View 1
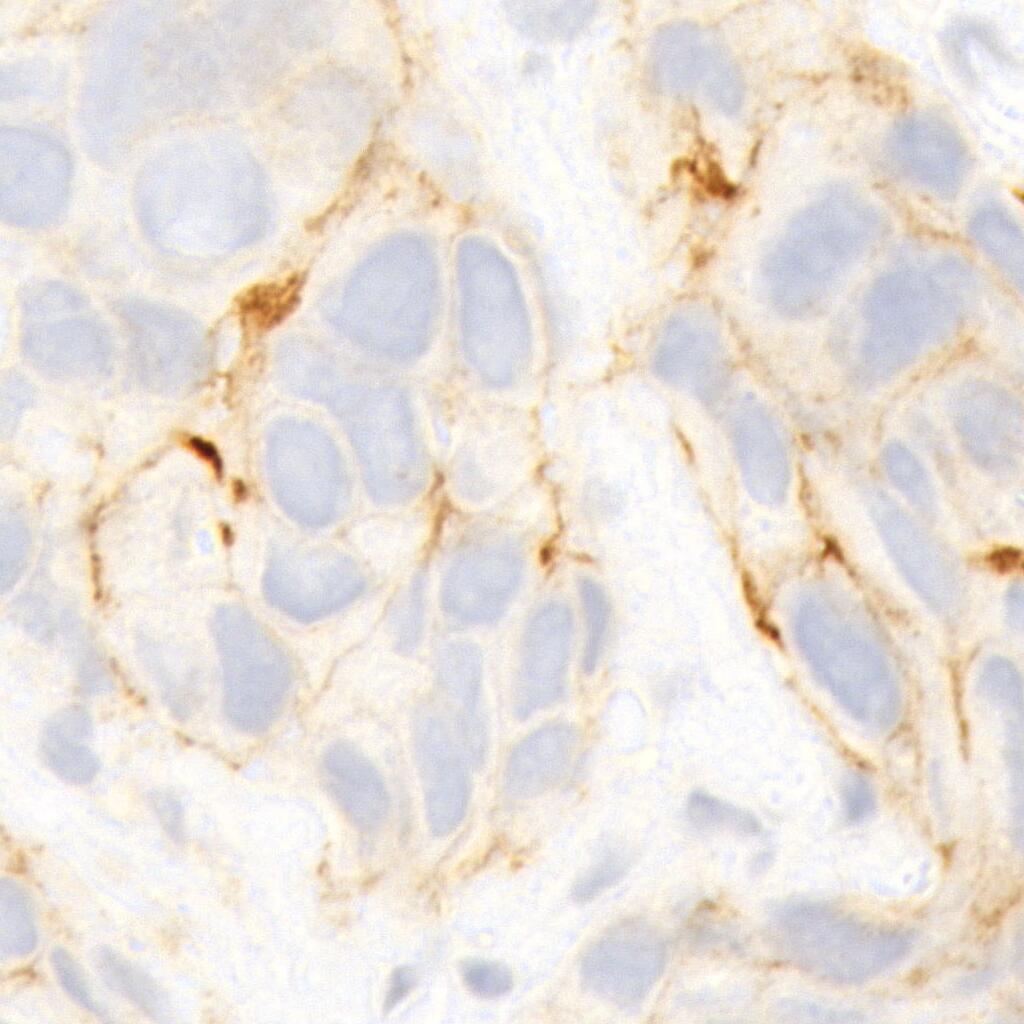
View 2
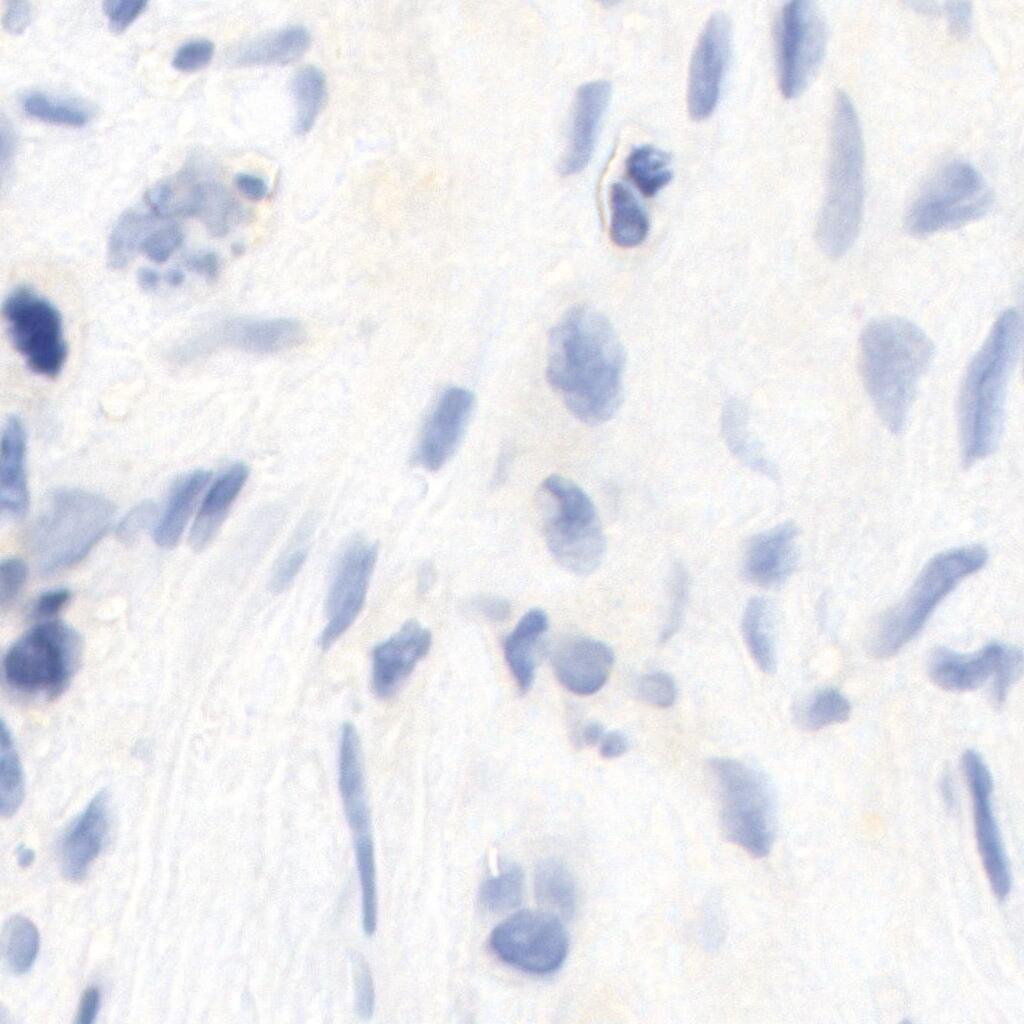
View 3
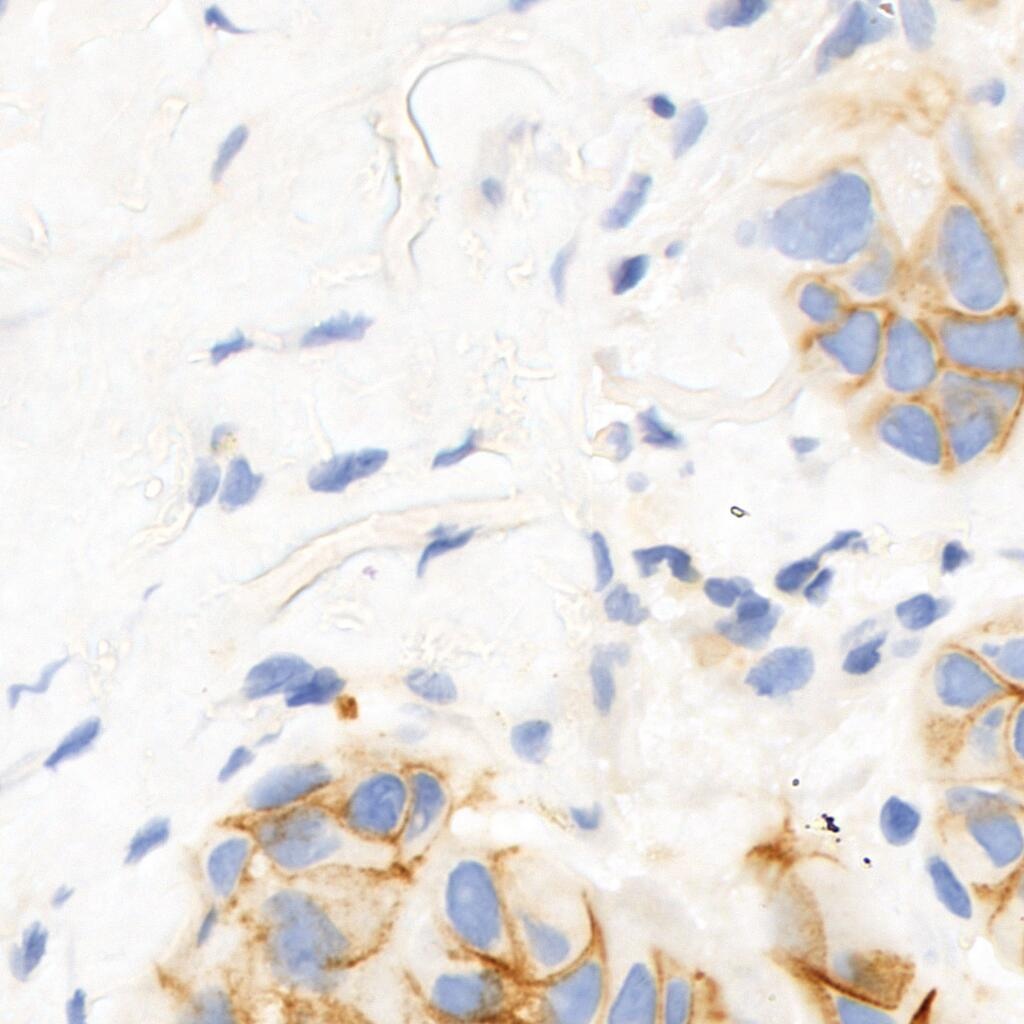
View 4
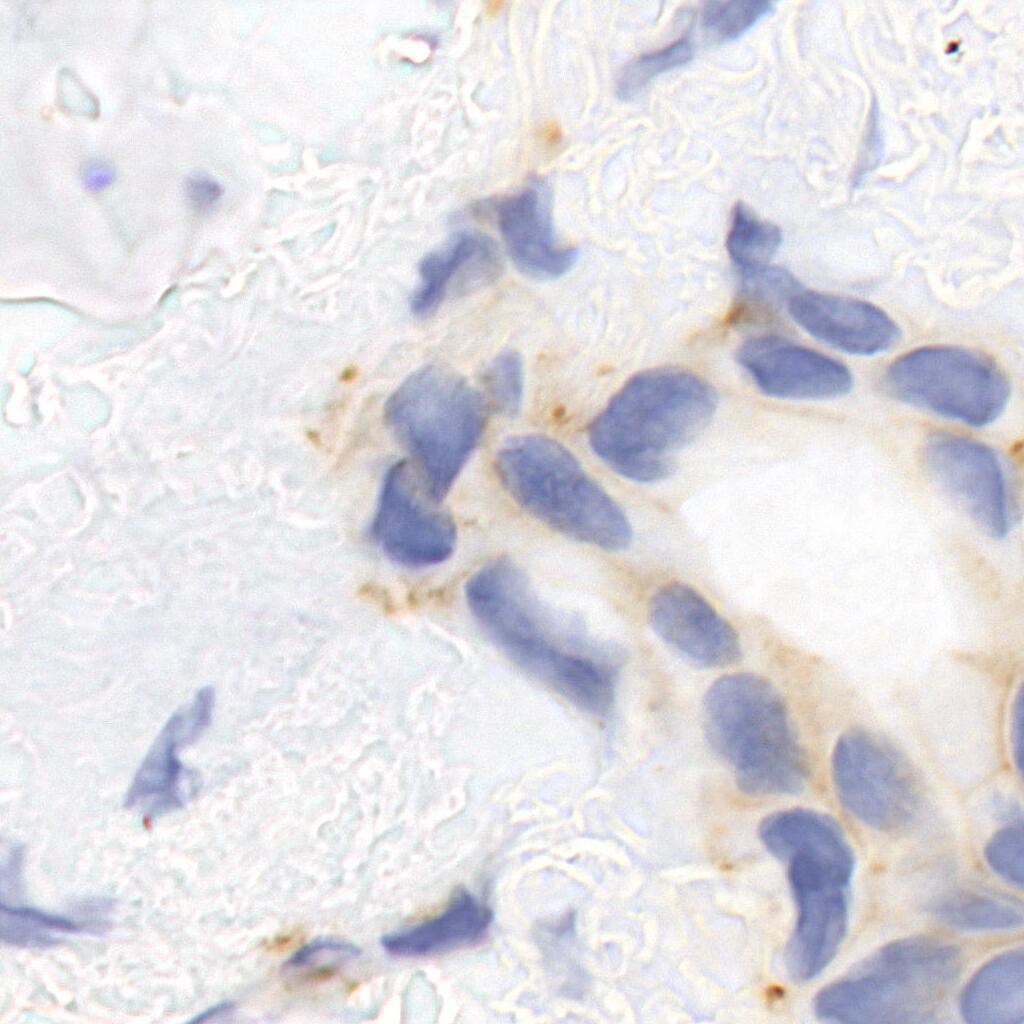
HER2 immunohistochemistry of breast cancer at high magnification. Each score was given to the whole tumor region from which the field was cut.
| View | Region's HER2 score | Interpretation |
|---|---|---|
| 1 | 1+ | negative |
| 2 | 0 | negative |
| 3 | 2+ | equivocal |
| 4 | 1+ | negative |